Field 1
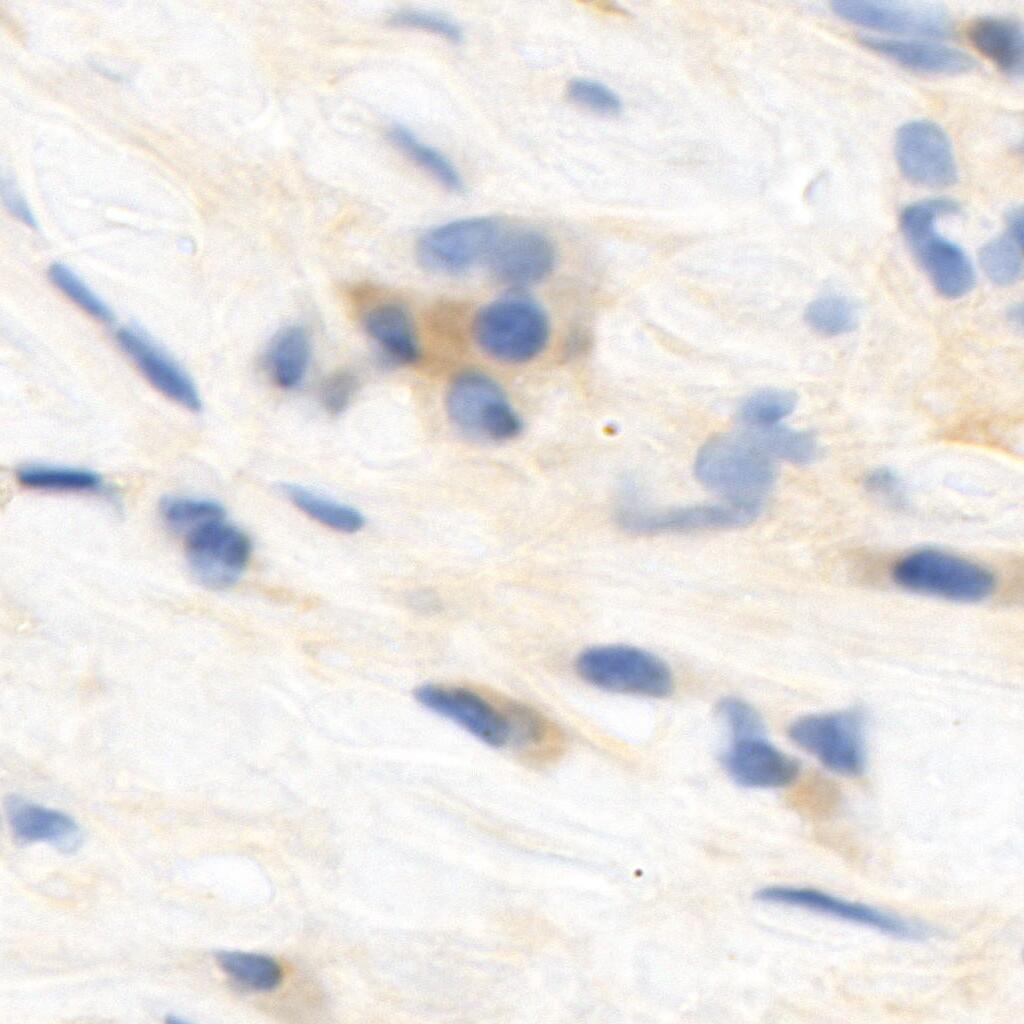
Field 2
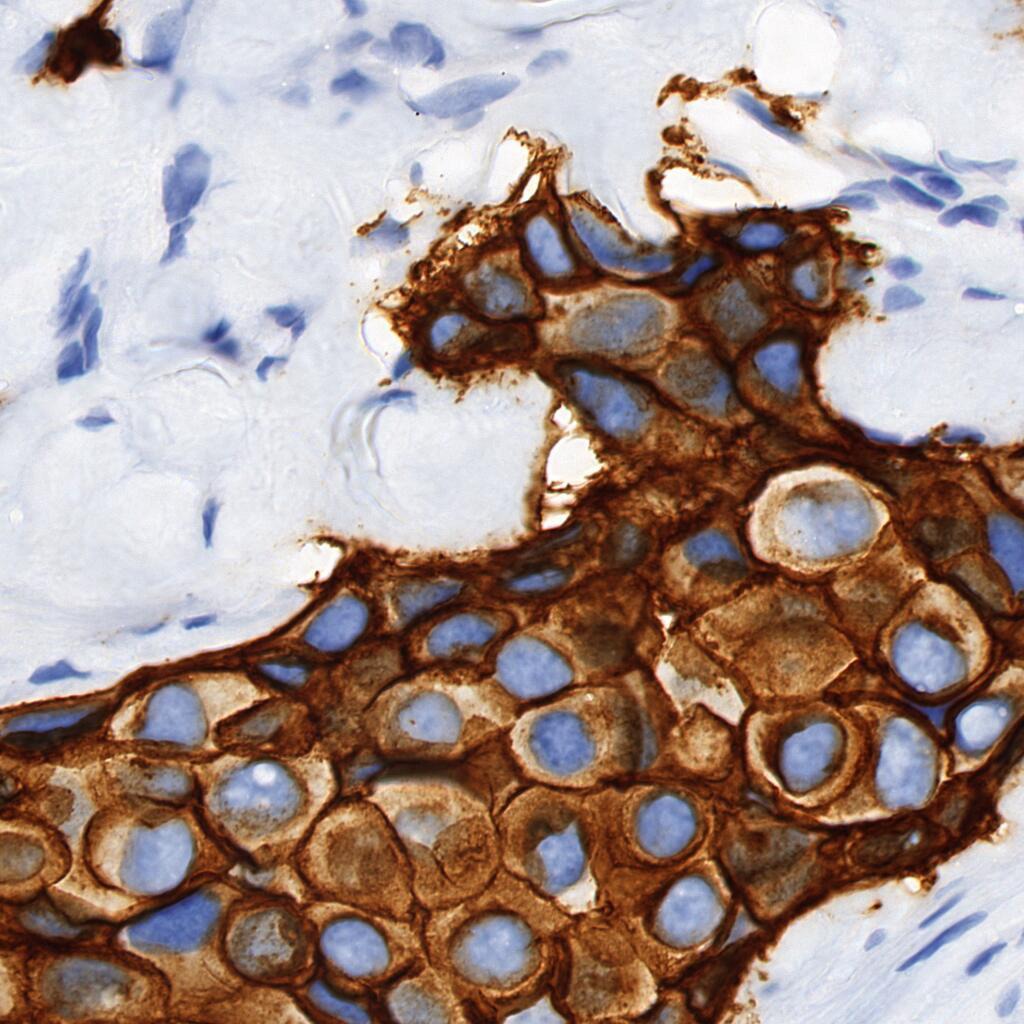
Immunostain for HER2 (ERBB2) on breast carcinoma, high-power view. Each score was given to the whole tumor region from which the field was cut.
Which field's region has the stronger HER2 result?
The region of Field 2 (3+) scores higher than the region of Field 1 (0).
Field 1: negative.
Field 2: positive.